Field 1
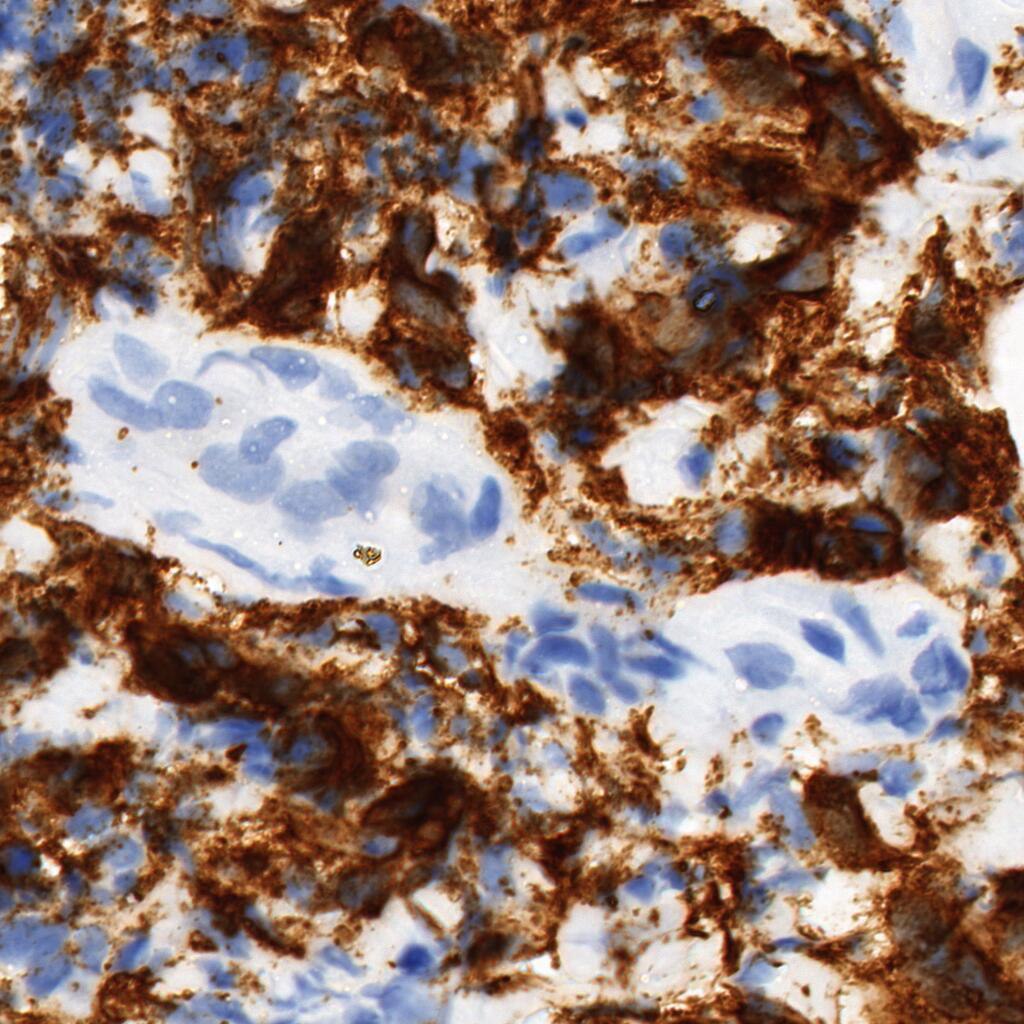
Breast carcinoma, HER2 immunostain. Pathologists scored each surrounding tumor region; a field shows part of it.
{"region_her2_score": "3+", "interpretation": "positive"}
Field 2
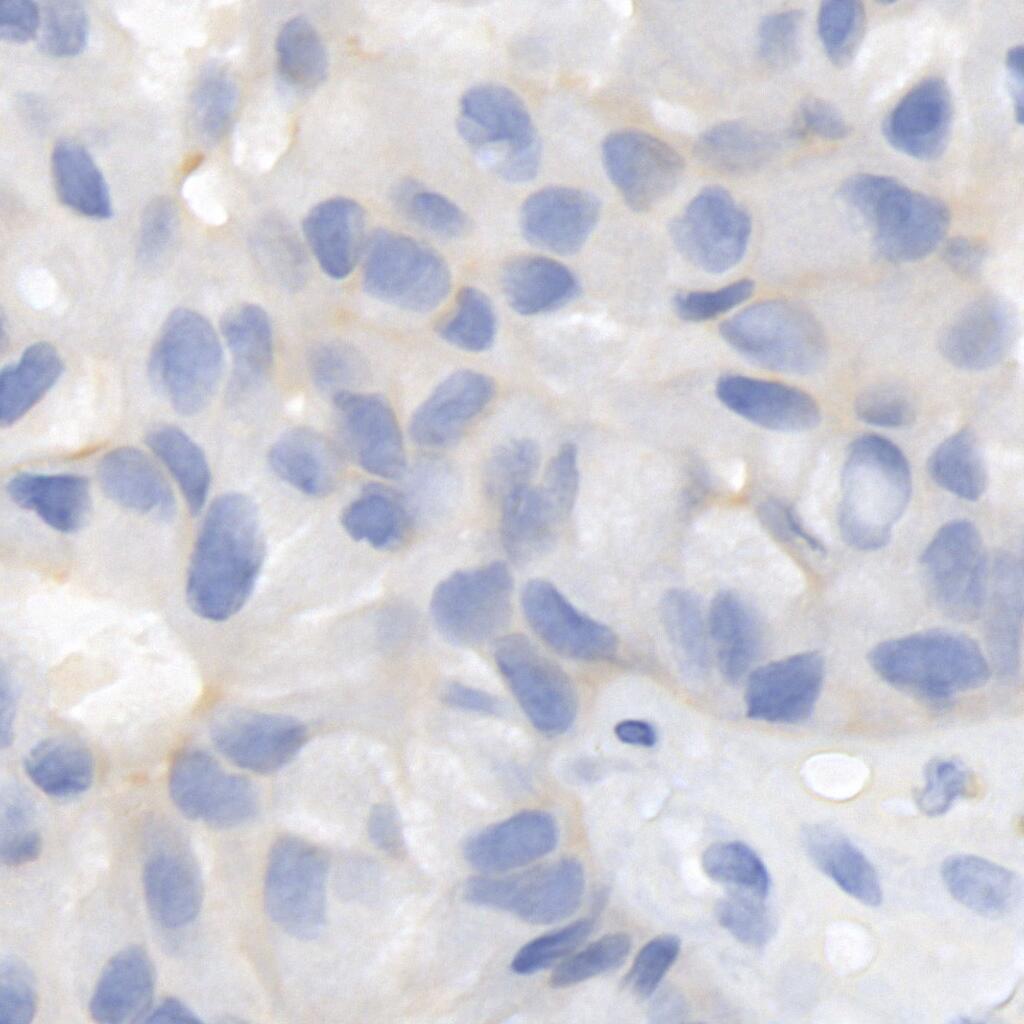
{"region_her2_score": "0", "interpretation": "negative"}